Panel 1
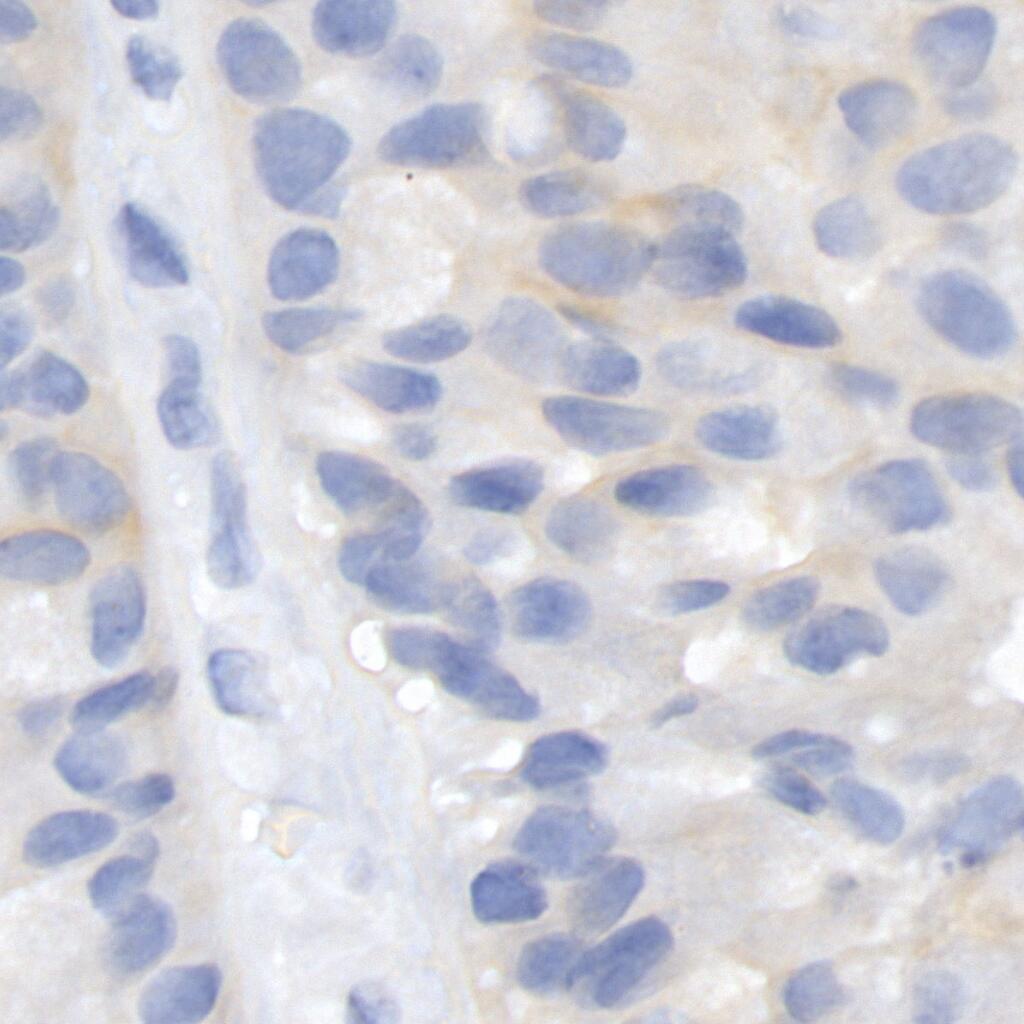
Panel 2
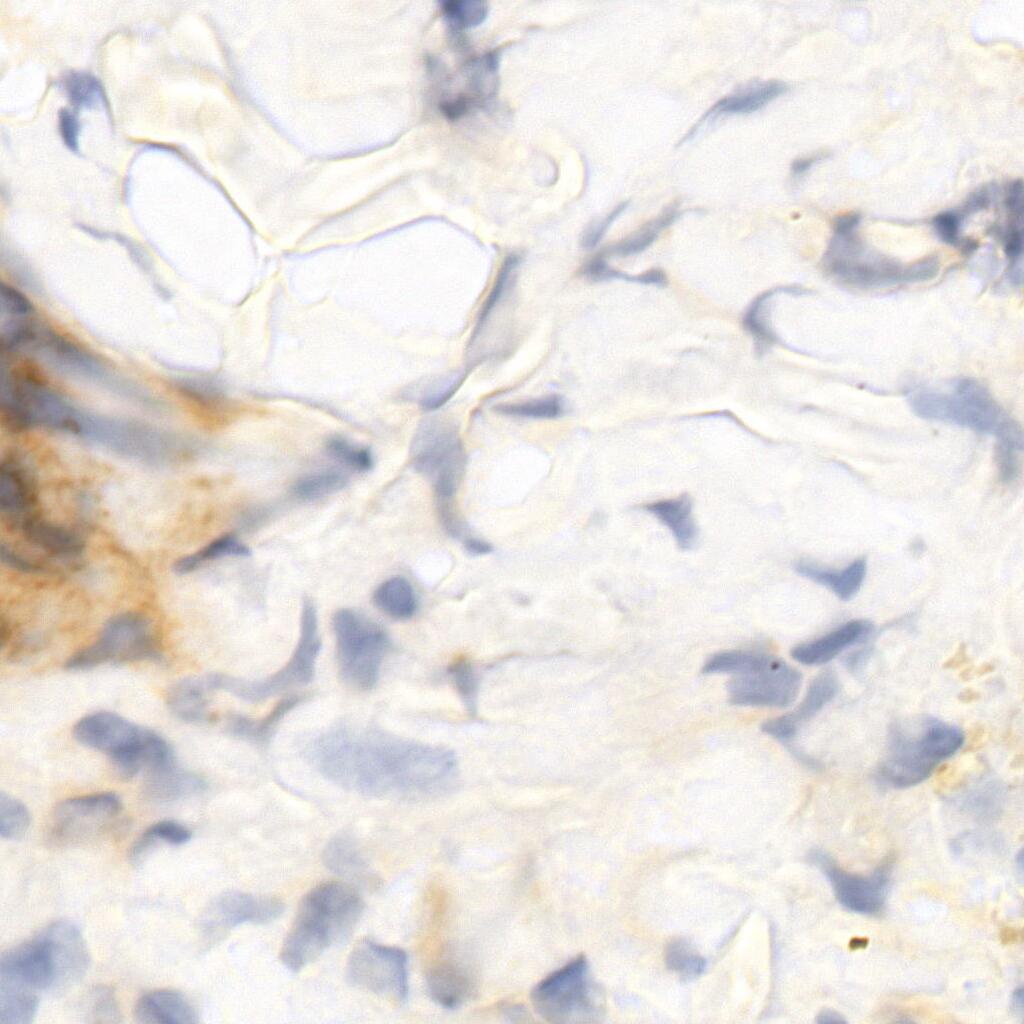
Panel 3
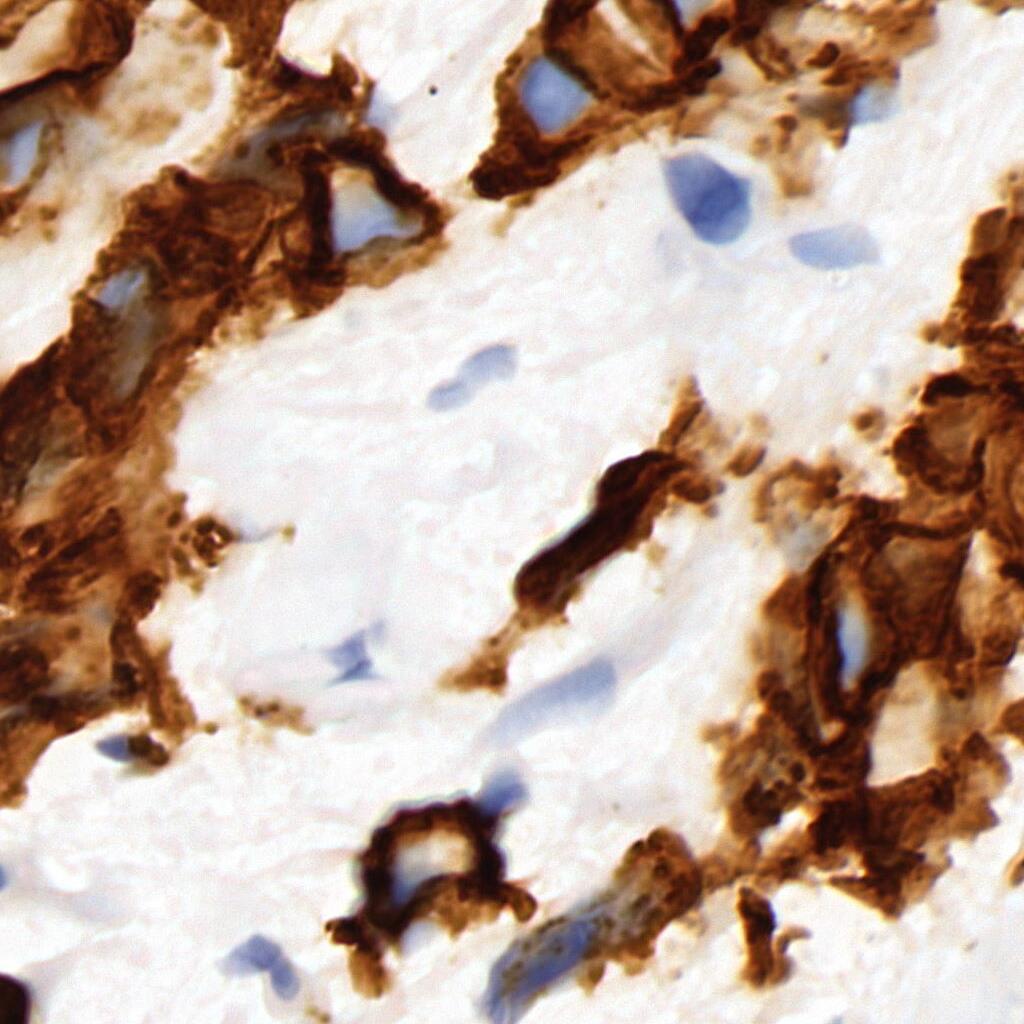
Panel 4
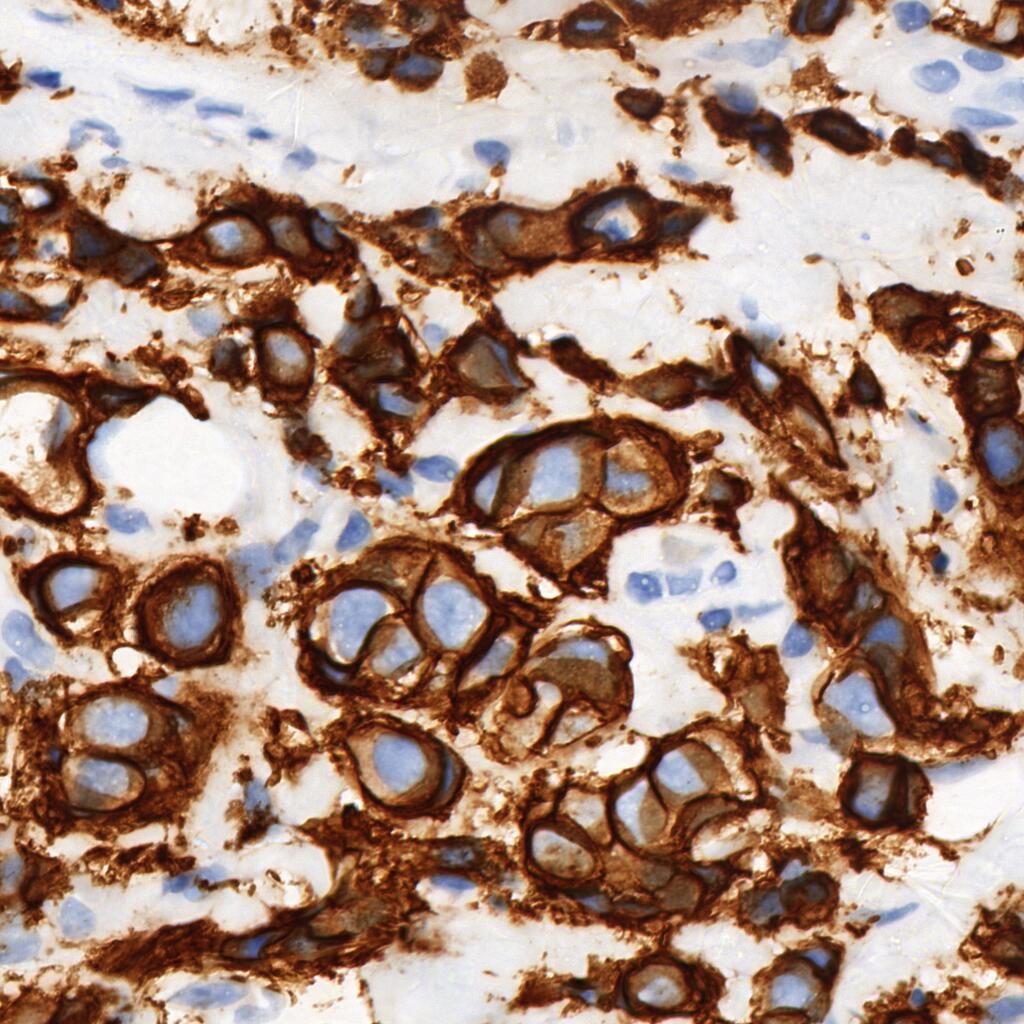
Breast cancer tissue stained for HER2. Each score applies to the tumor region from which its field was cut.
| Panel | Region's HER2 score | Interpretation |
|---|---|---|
| 1 | 0 | negative |
| 2 | 1+ | negative |
| 3 | 3+ | positive |
| 4 | 3+ | positive |